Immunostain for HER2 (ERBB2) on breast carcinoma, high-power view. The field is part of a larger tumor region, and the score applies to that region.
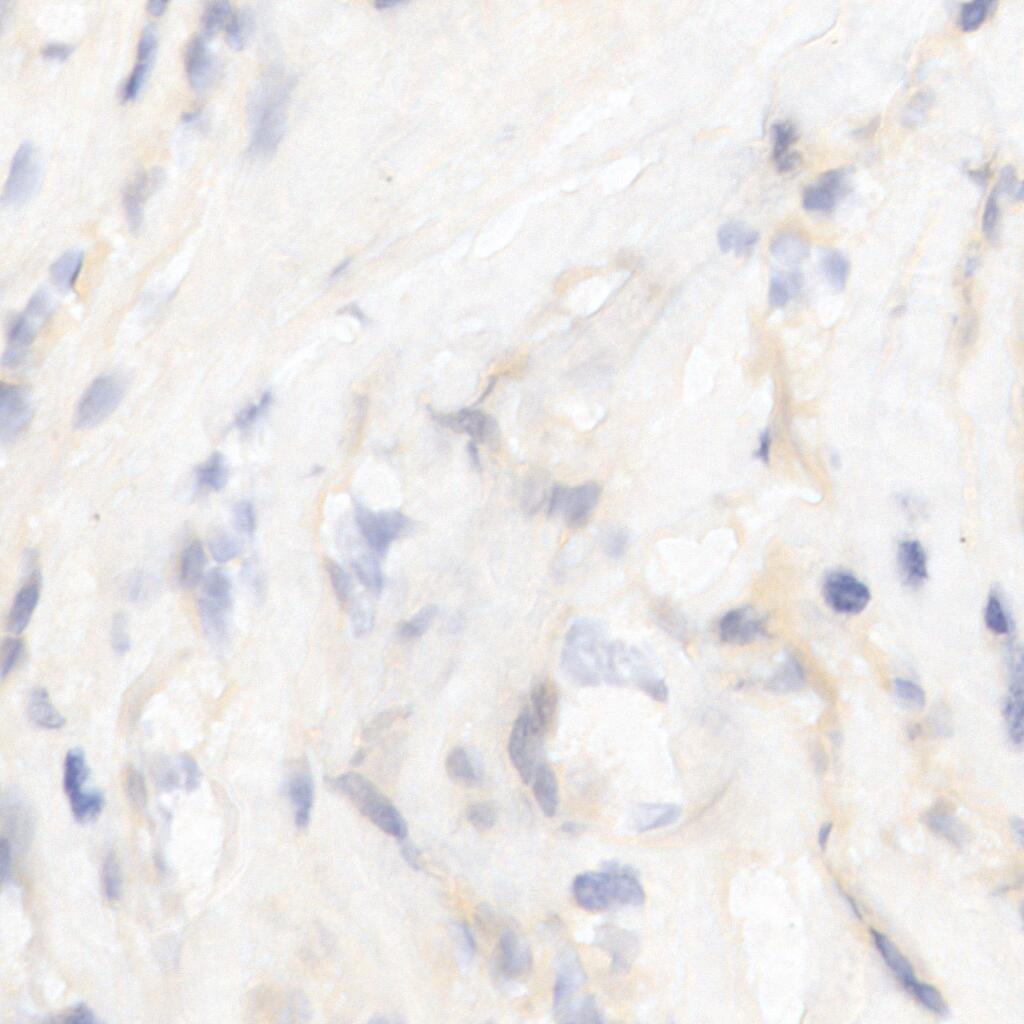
IHC score of the tumor region: 0
Interpretation: negative